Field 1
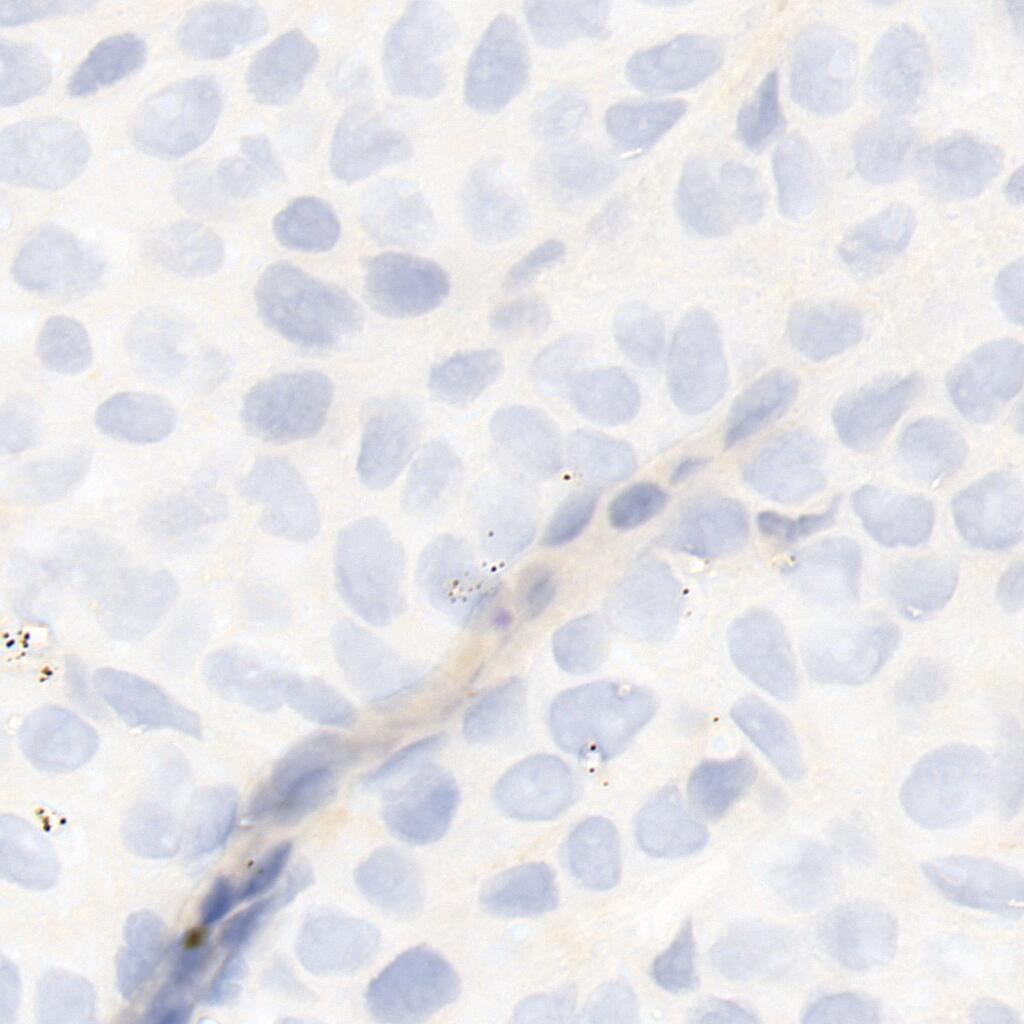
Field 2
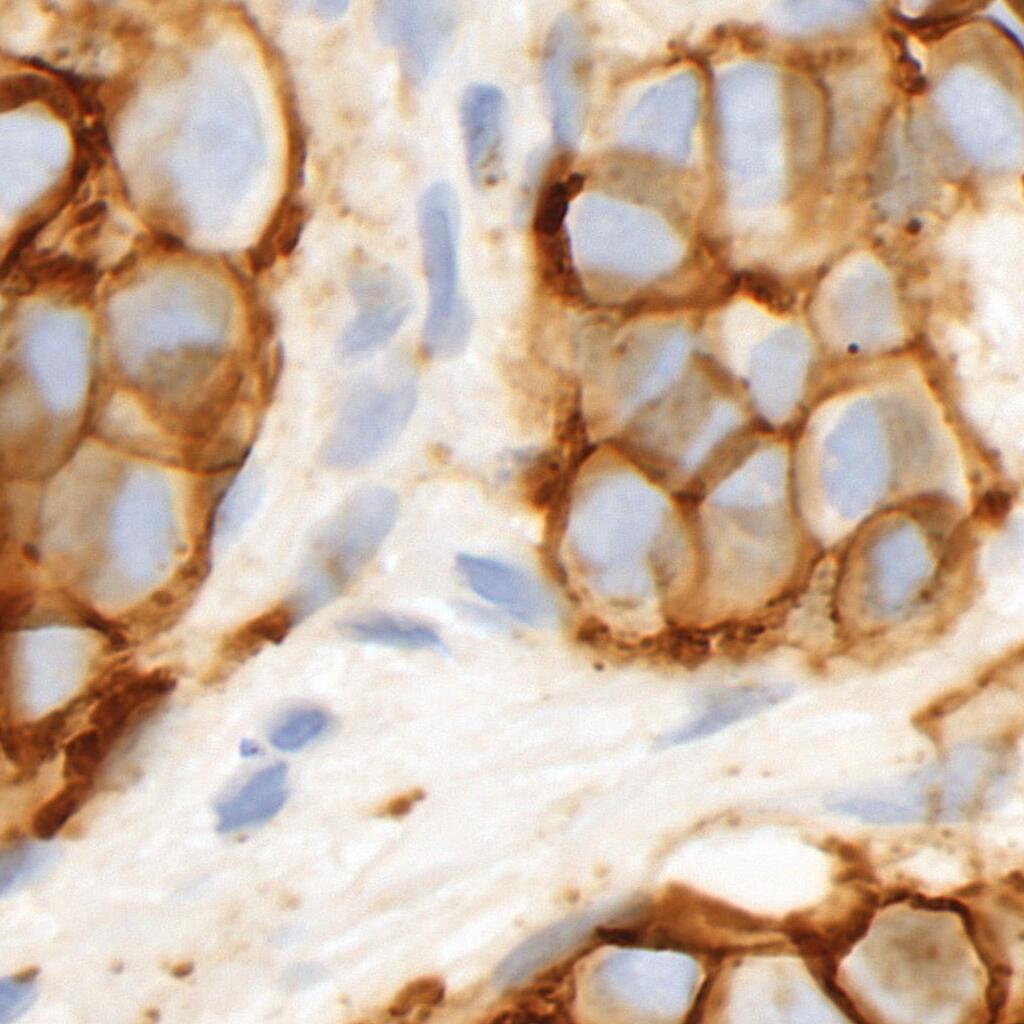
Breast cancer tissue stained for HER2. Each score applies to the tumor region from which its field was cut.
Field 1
HER2 score of the region: 0 (negative).
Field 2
IHC score of the tumor region: 3+, positive.